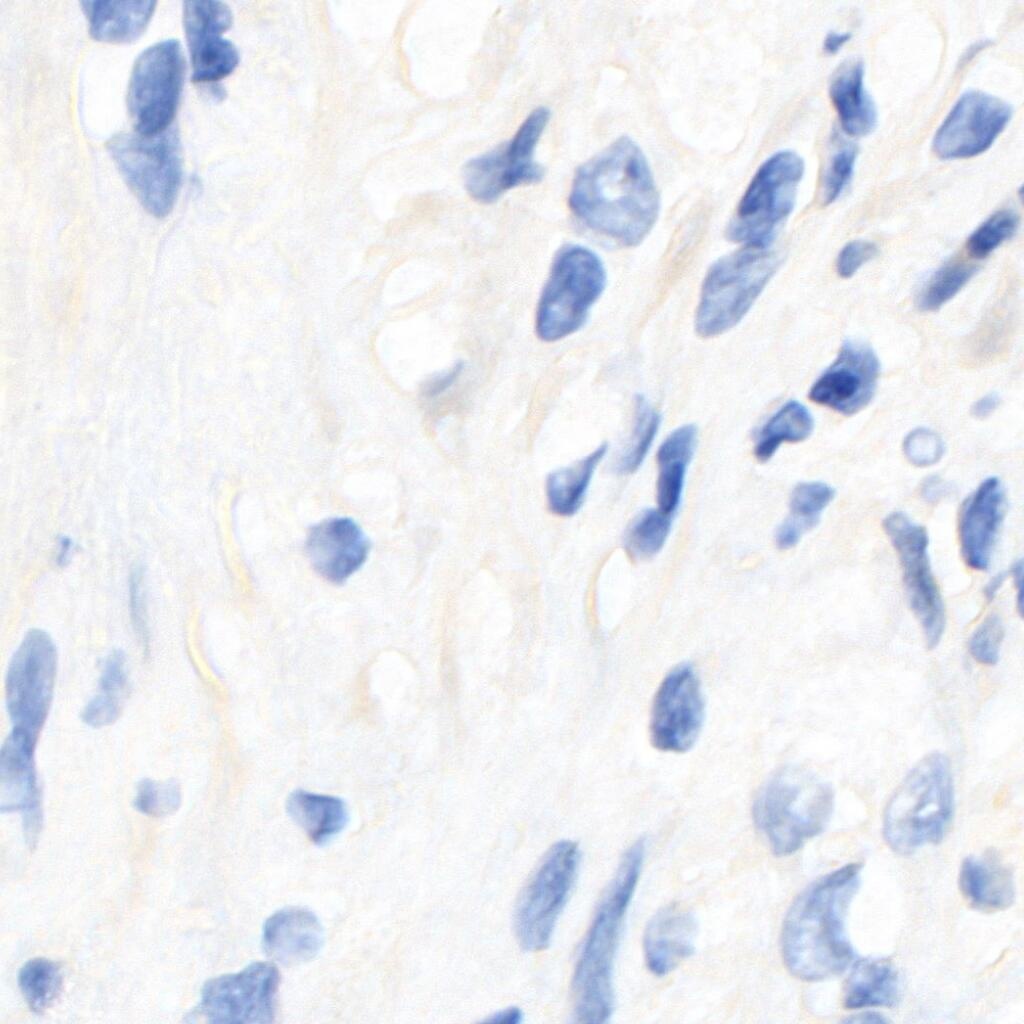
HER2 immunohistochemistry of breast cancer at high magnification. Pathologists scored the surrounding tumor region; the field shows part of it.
{"region_her2_score": "0", "interpretation": "negative"}